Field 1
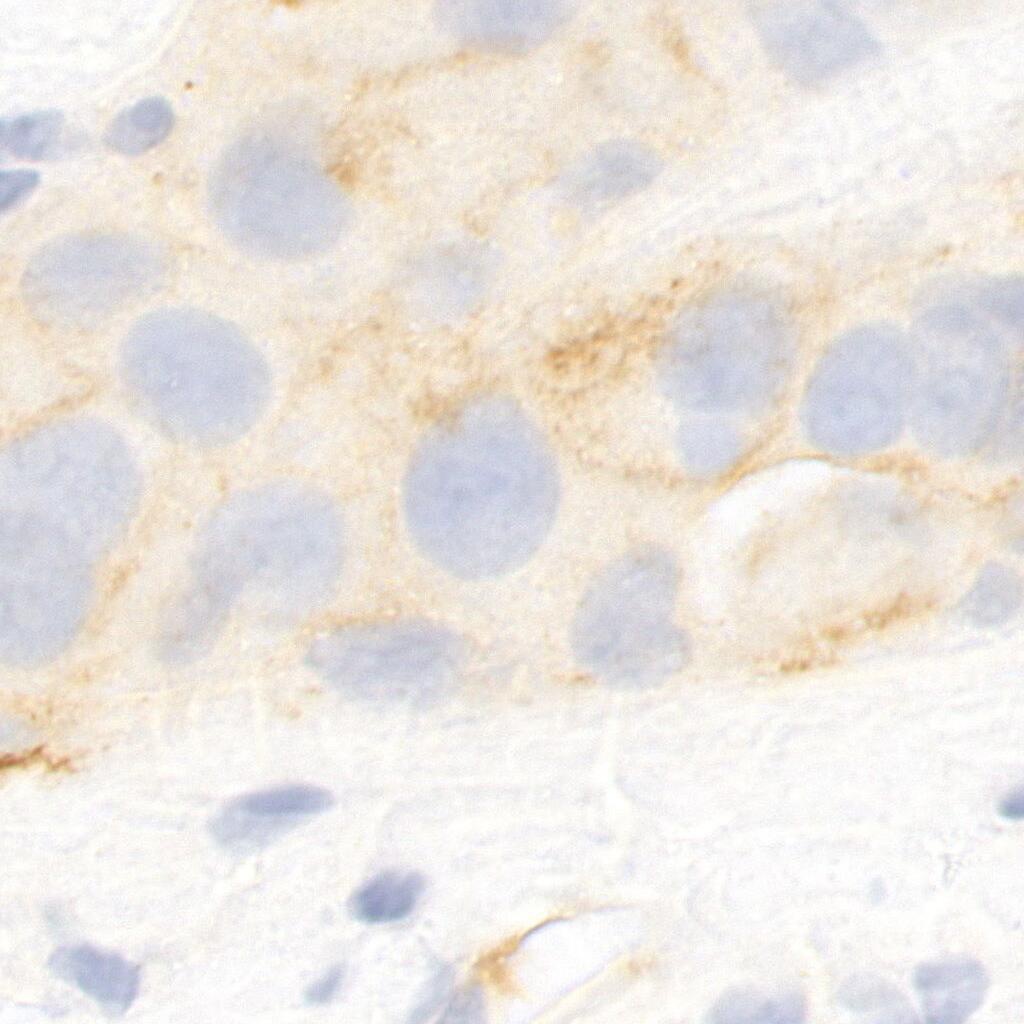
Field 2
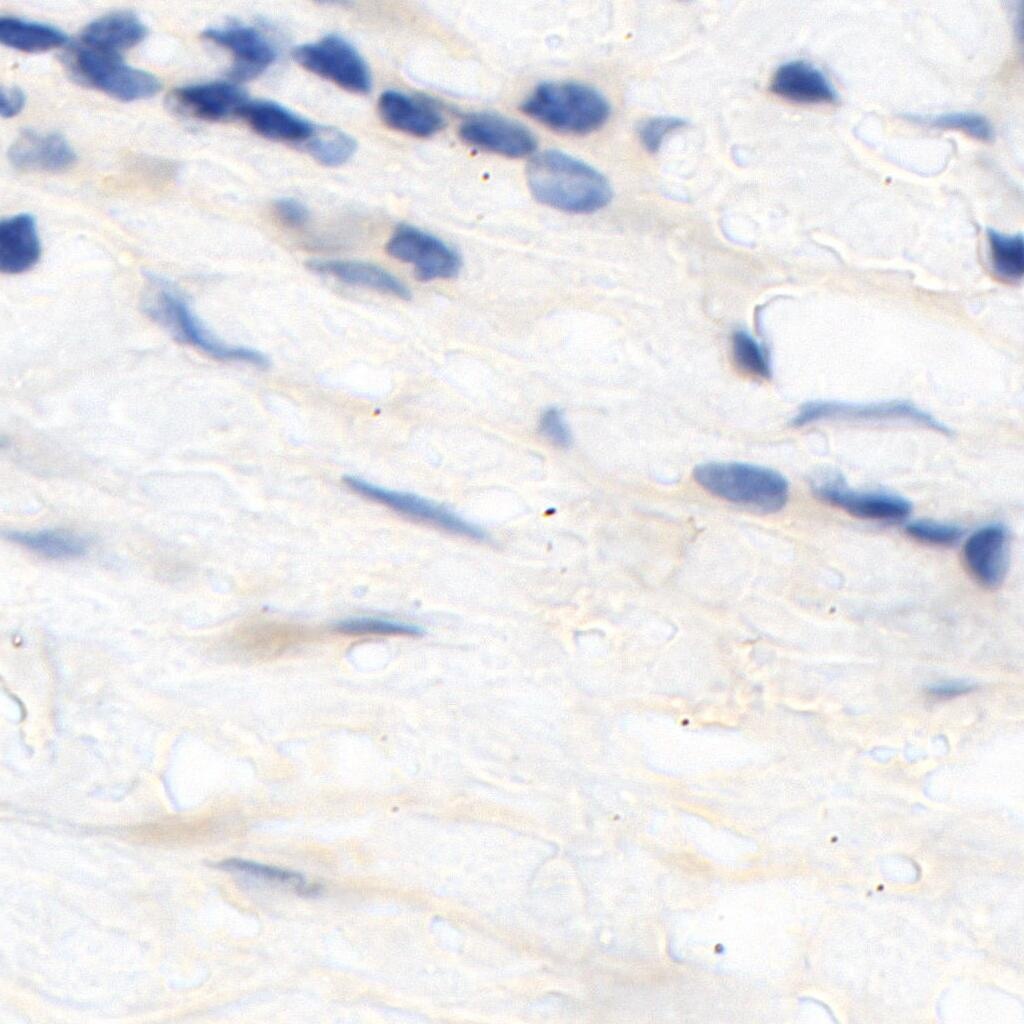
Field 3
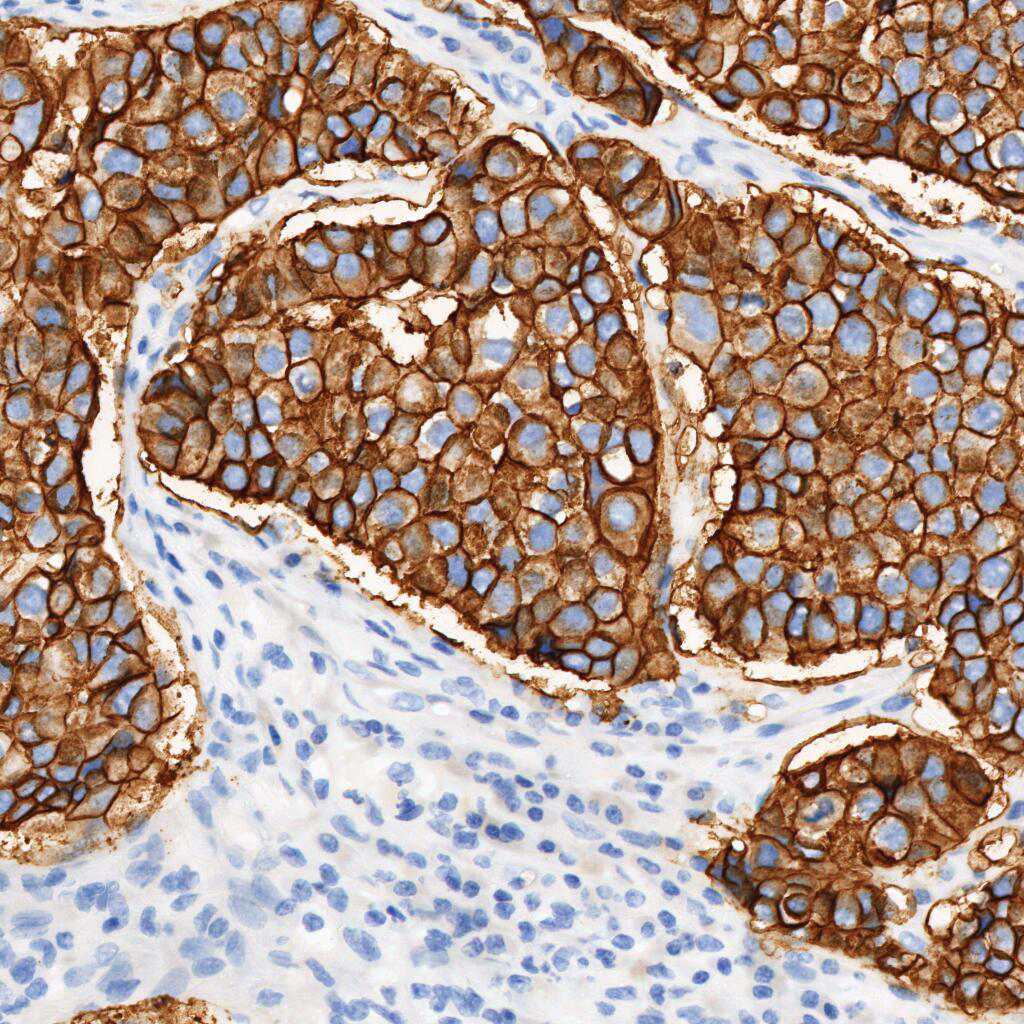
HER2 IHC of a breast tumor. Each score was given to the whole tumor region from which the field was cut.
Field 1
HER2 score of the region: 1+, negative. This score means faint or weak, incomplete membrane staining.
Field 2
The region scores 0, which is negative.
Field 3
The region scores 3+, which is positive.